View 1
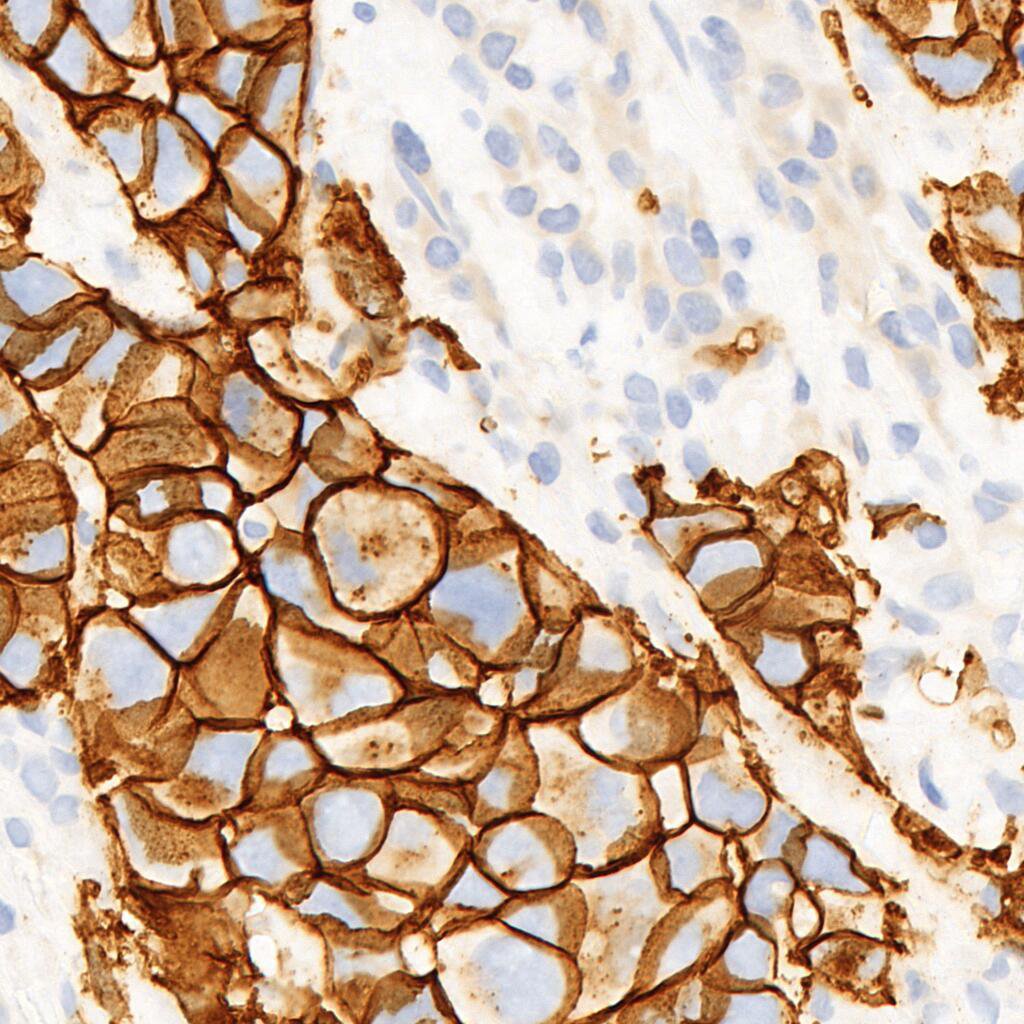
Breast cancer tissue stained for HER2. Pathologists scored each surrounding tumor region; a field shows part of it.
{"region_her2_ihc_score": "3+", "interpretation": "positive"}
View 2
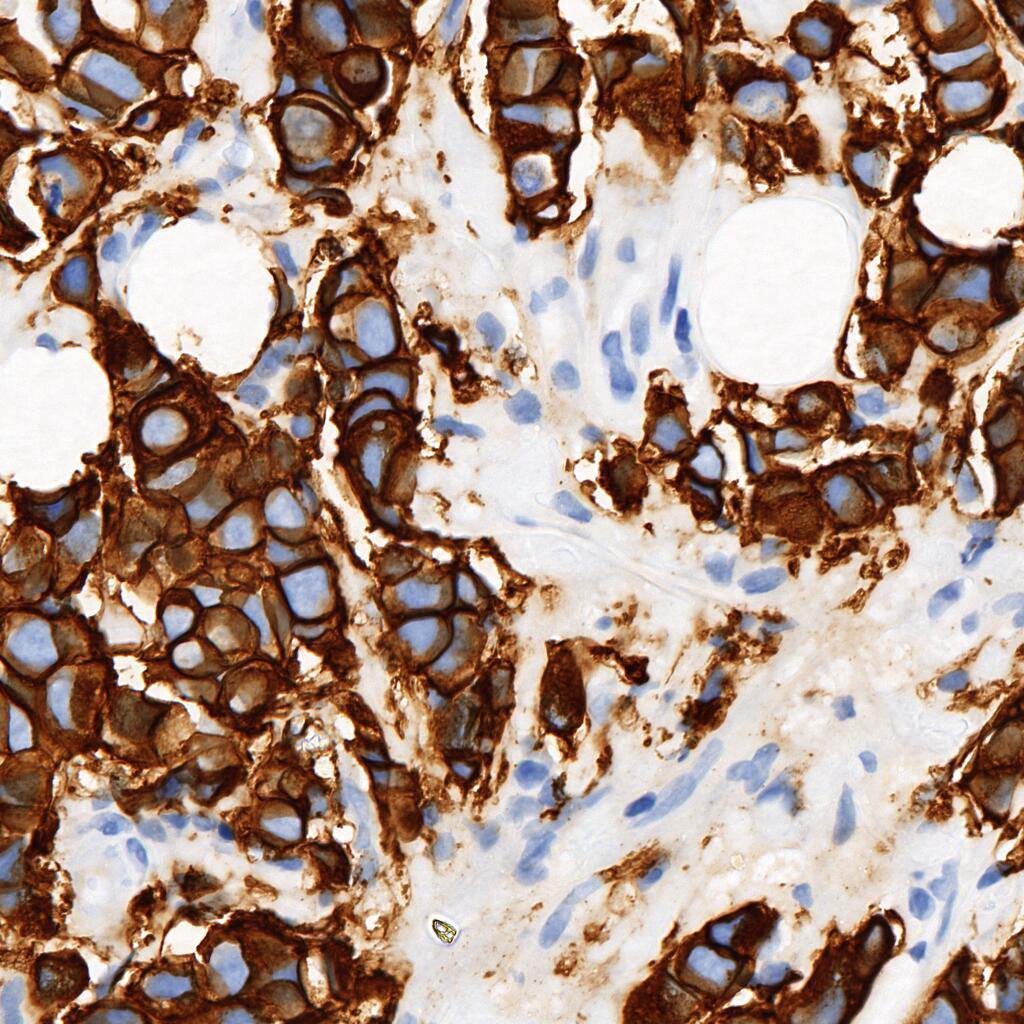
{"region_her2_score": "3+", "interpretation": "positive"}